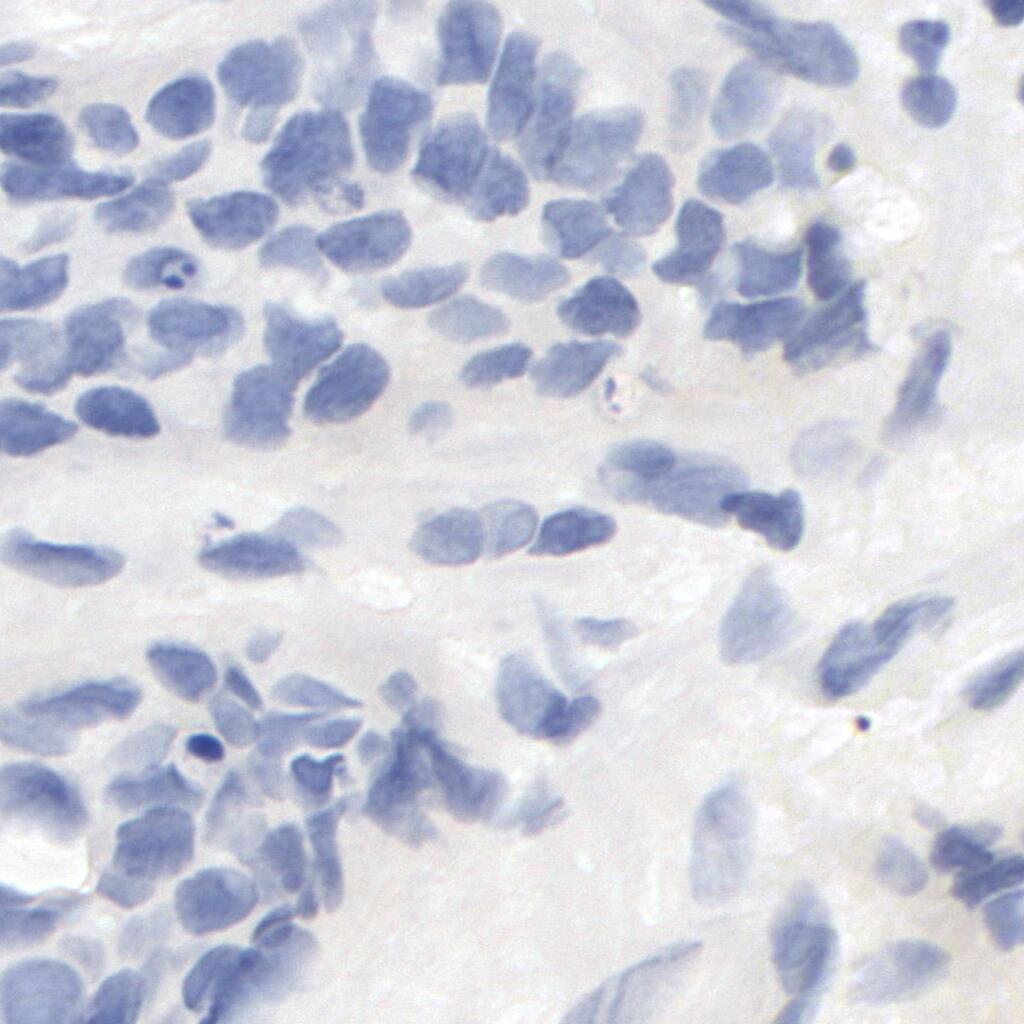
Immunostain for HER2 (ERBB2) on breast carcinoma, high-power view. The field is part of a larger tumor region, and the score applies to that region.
Region's HER2 IHC score: 0
Interpretation: negative